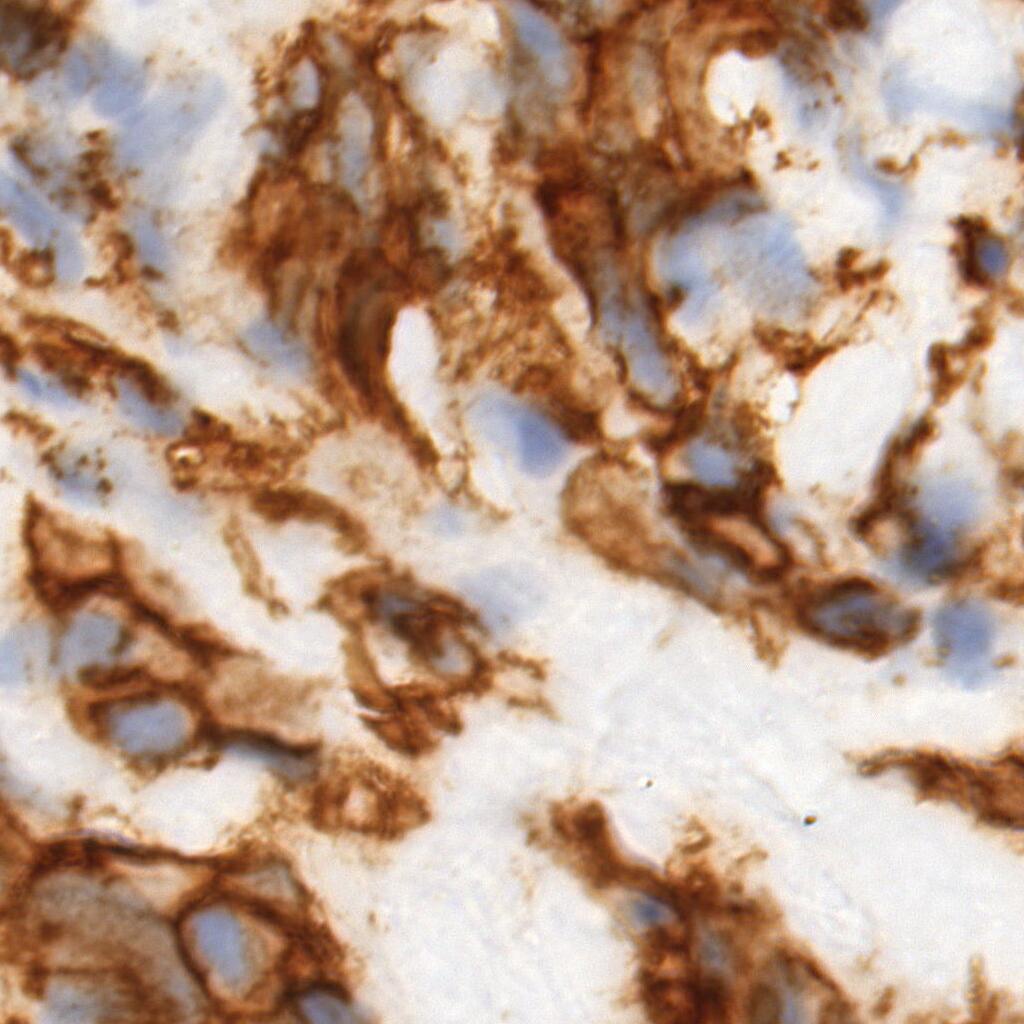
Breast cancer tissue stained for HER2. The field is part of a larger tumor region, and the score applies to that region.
Region's HER2 IHC score: 3+, positive.